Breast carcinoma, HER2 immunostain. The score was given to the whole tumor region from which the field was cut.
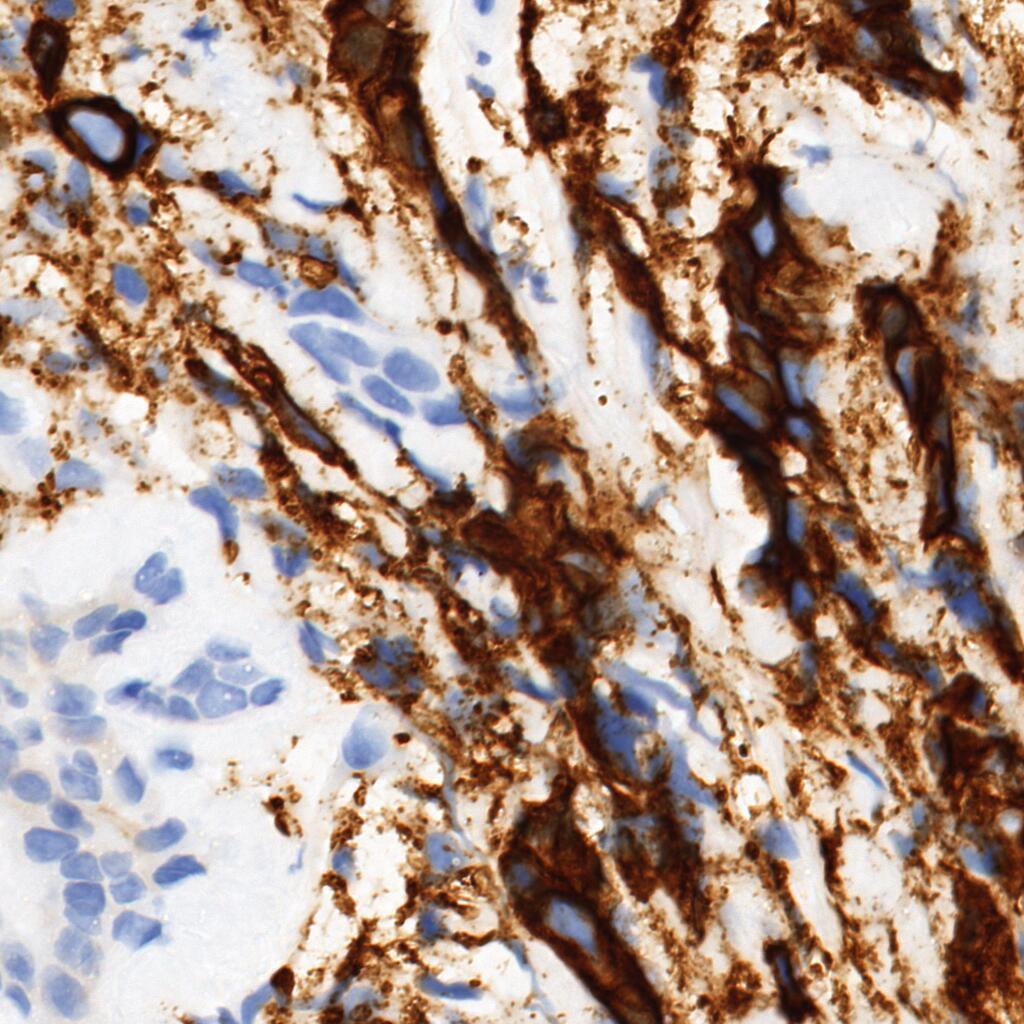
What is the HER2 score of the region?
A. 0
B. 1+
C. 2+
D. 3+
D. 3+